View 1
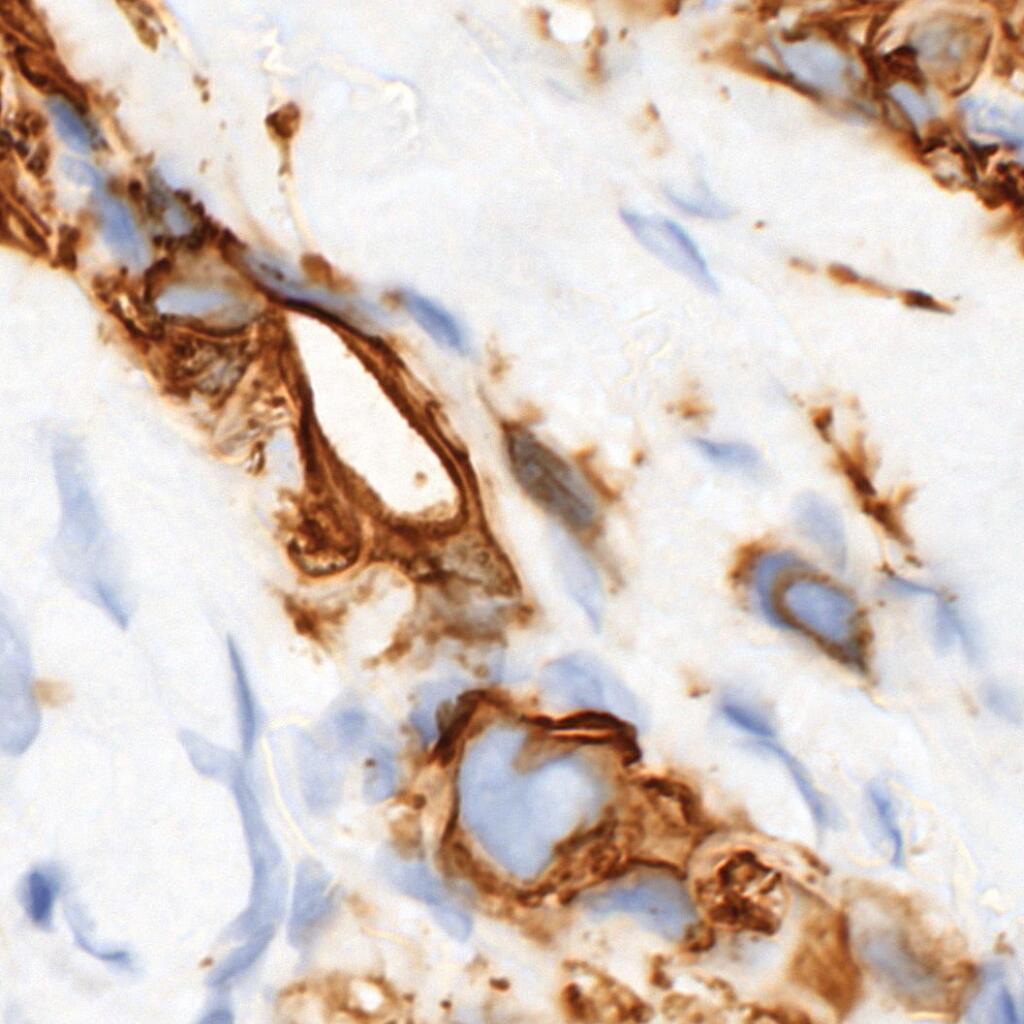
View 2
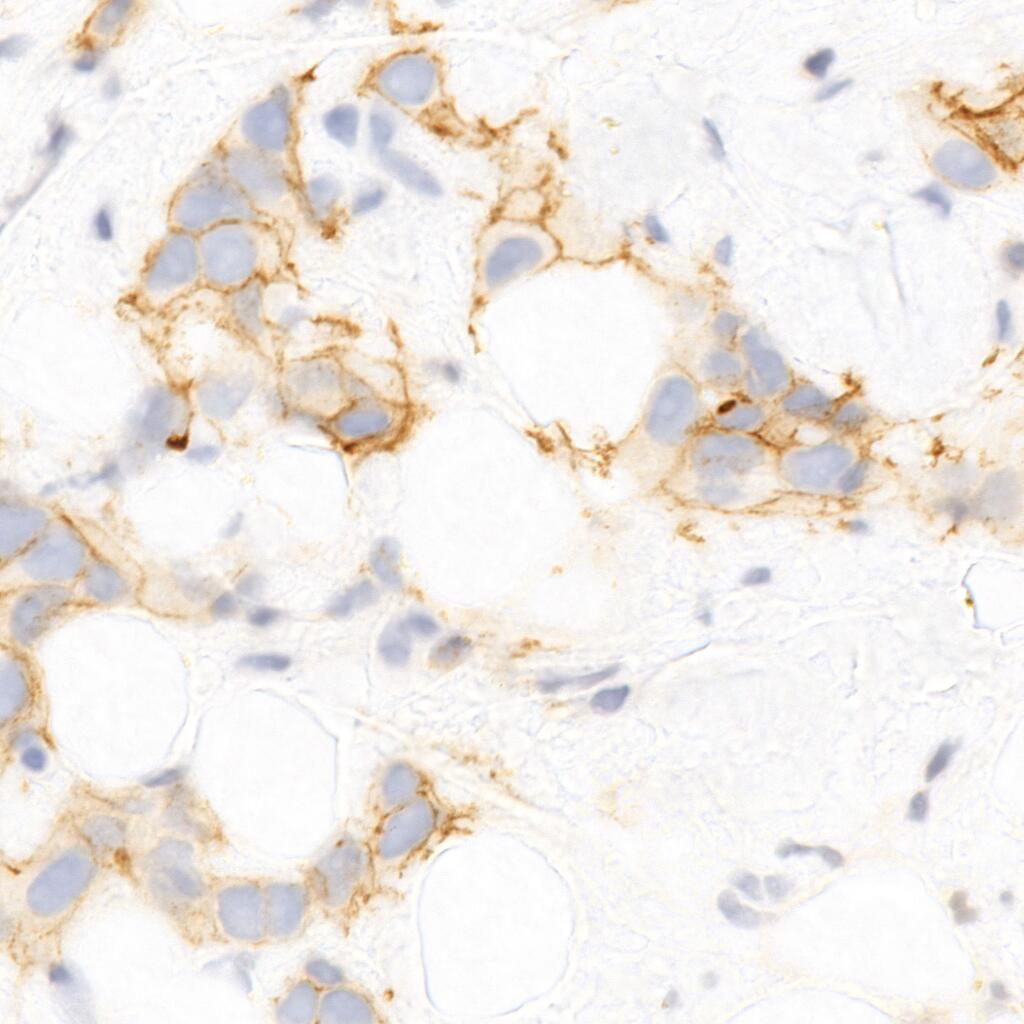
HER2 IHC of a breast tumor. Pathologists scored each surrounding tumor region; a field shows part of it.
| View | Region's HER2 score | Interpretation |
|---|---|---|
| 1 | 3+ | positive |
| 2 | 1+ | negative |